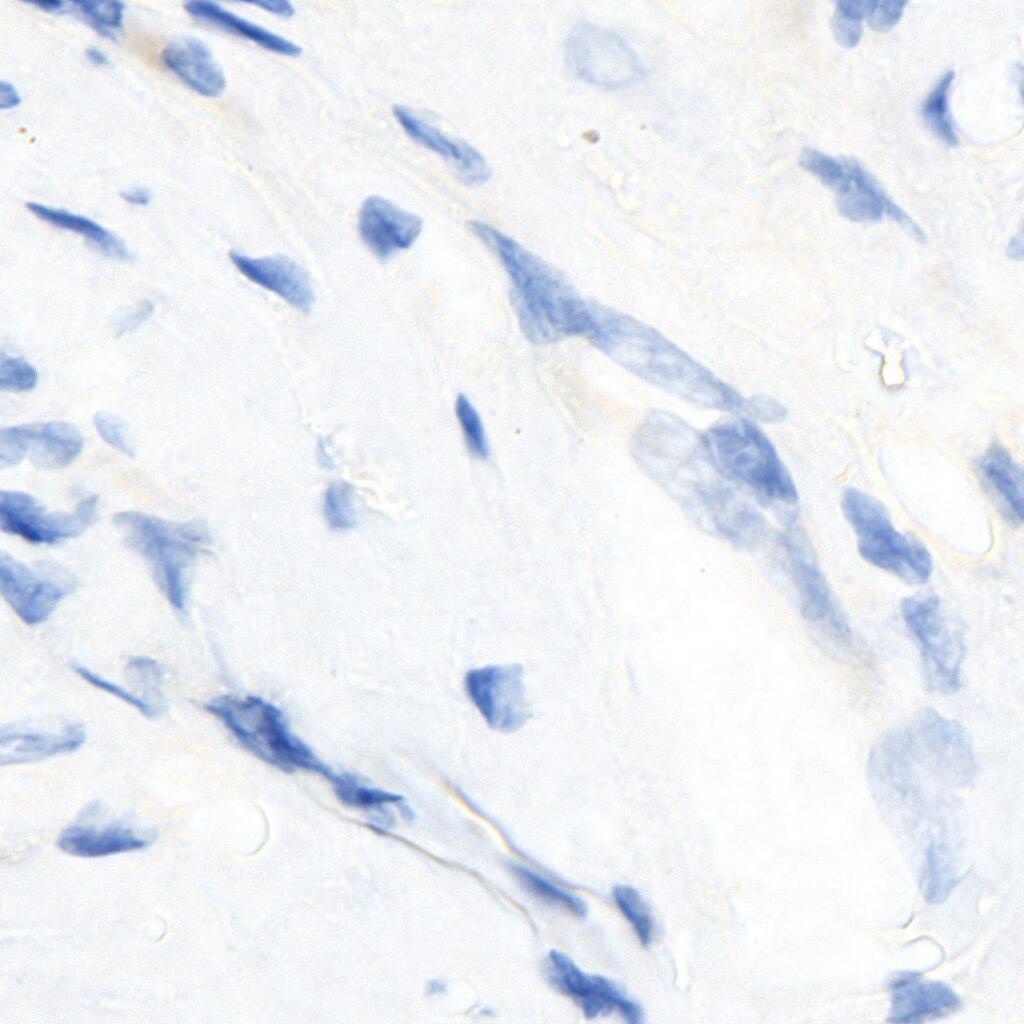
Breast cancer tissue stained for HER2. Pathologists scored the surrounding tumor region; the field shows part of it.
Region's HER2 IHC score: 0
Interpretation: negative